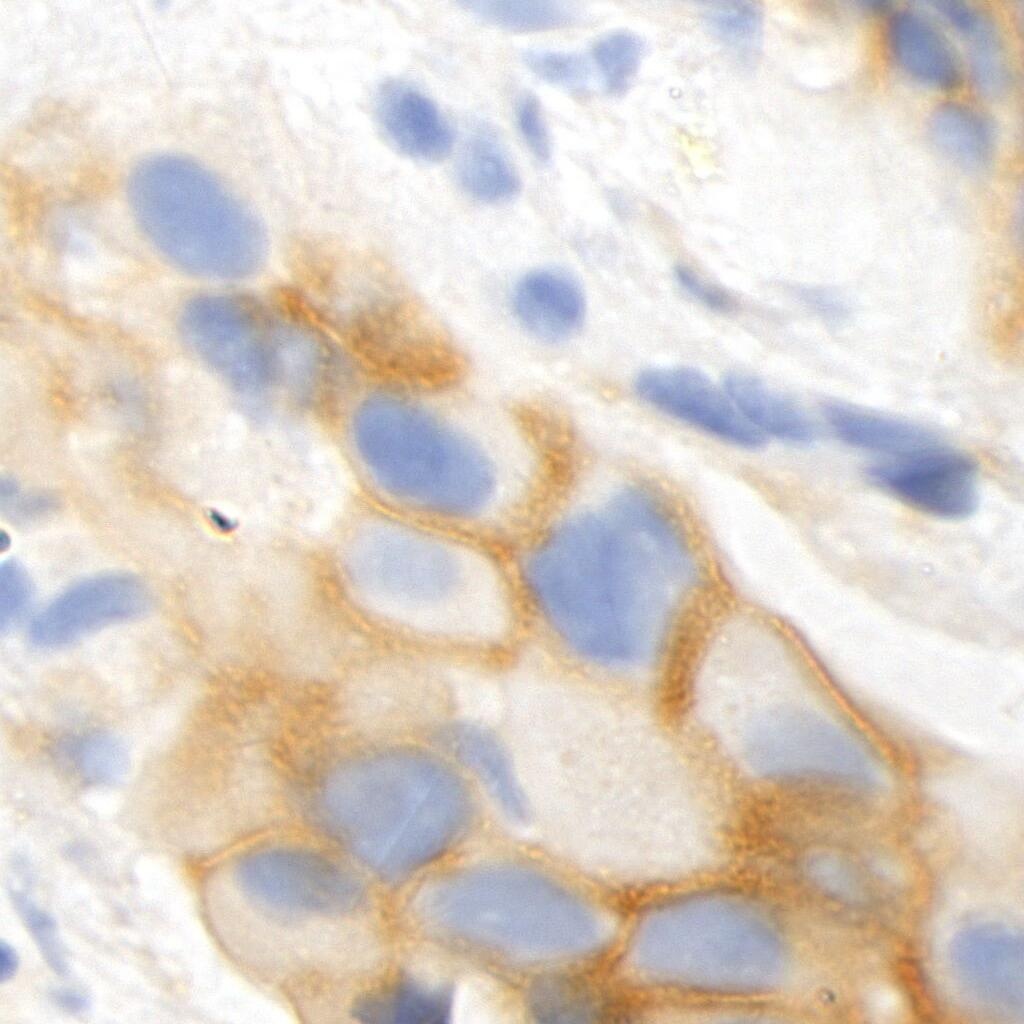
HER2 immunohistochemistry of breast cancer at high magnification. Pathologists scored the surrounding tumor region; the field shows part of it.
The region scores 2+, a score defined as weak to moderate complete membrane staining in more than 10% of tumor cells. The result is equivocal. A patient's HER2 score is read over the whole tumor, not one field.